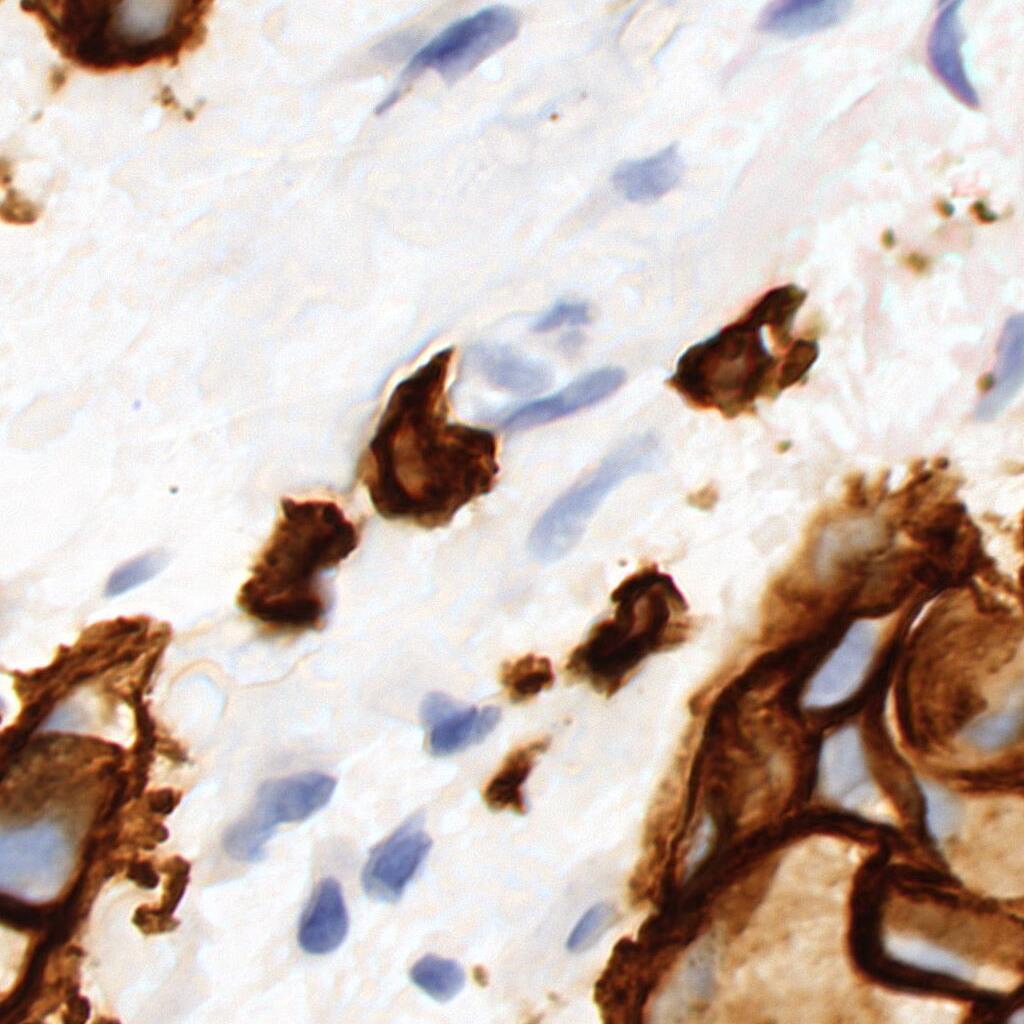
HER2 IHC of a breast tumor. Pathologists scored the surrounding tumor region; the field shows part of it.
The region is positive for HER2 by immunohistochemistry (score 3+). One field does not decide a patient's score, which is read over all tumor cells in the specimen.